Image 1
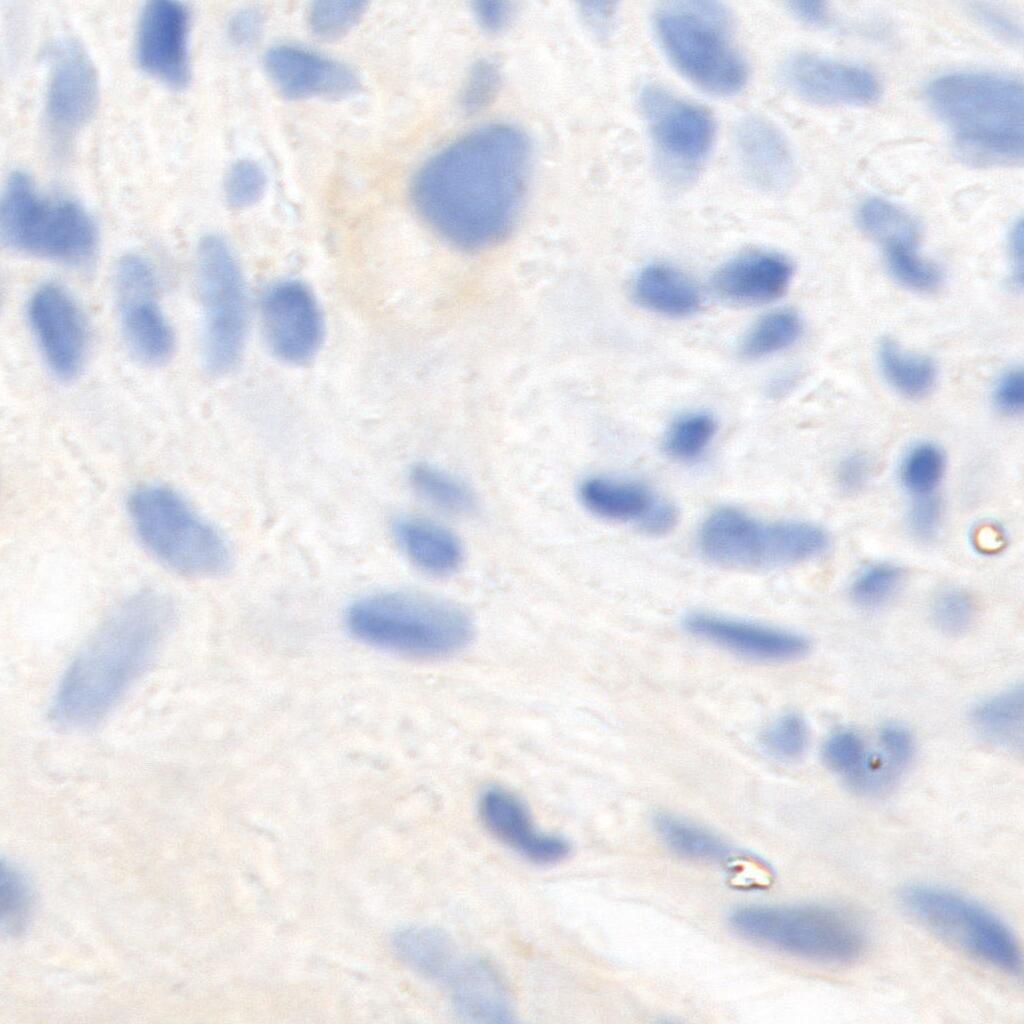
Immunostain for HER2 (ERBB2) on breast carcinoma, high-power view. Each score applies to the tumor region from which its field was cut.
{"region_her2_score": "0", "interpretation": "negative"}
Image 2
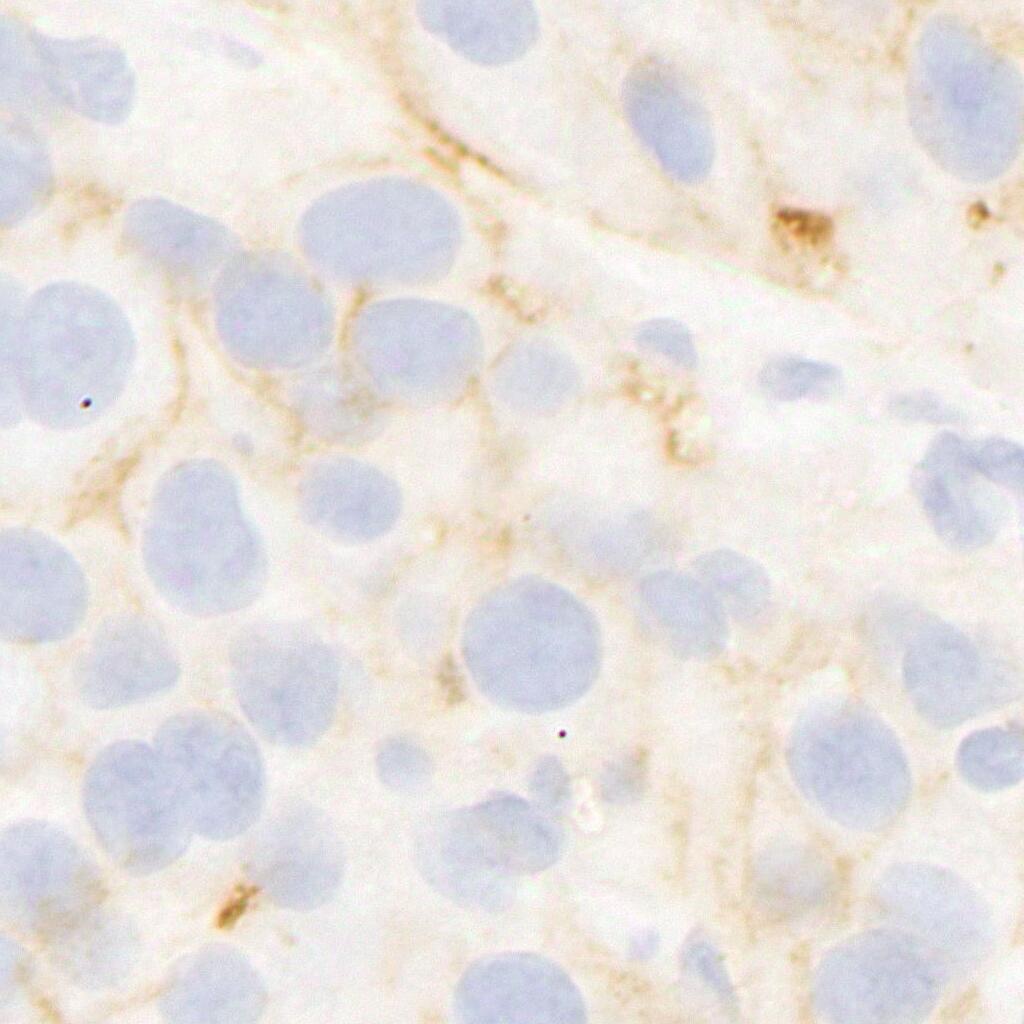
{"region_her2_score": "1+", "interpretation": "negative"}